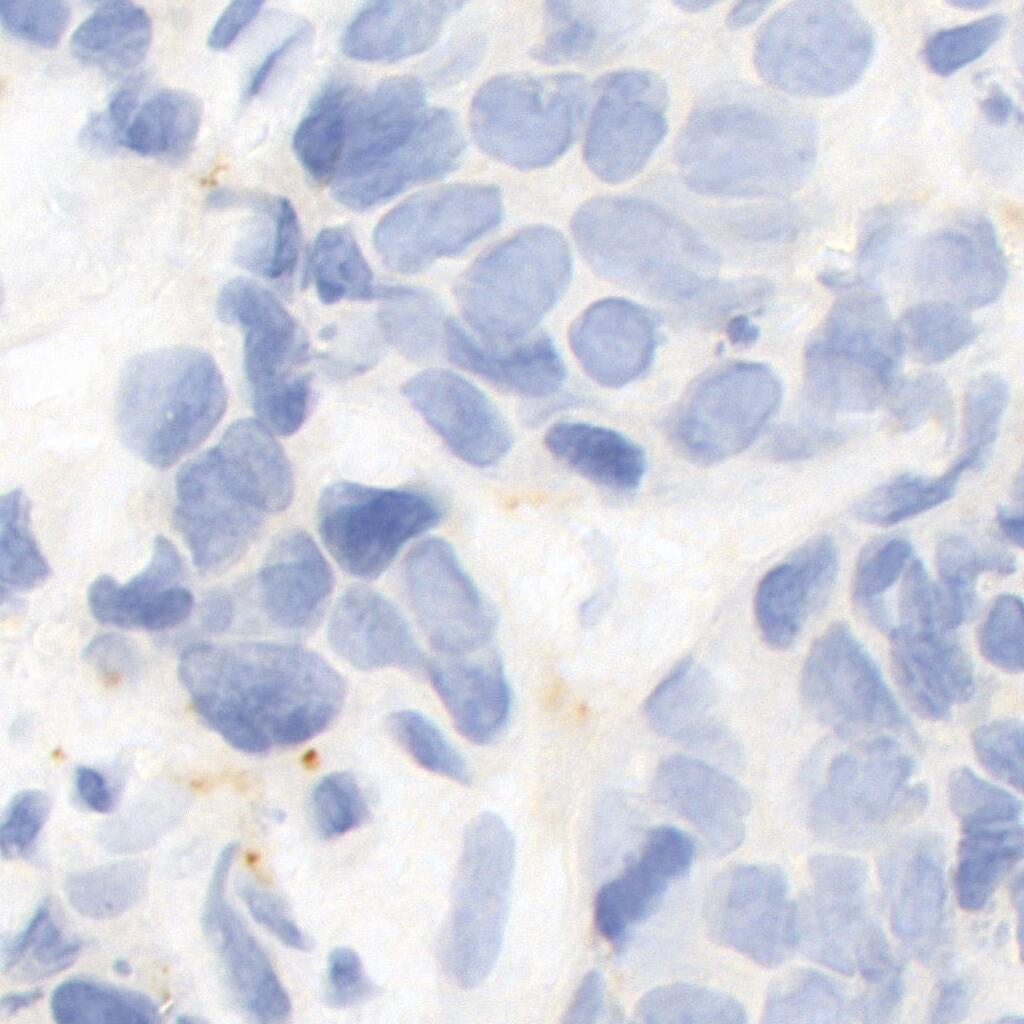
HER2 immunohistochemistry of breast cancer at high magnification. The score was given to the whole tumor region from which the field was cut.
Region's HER2 IHC score: 0, negative.